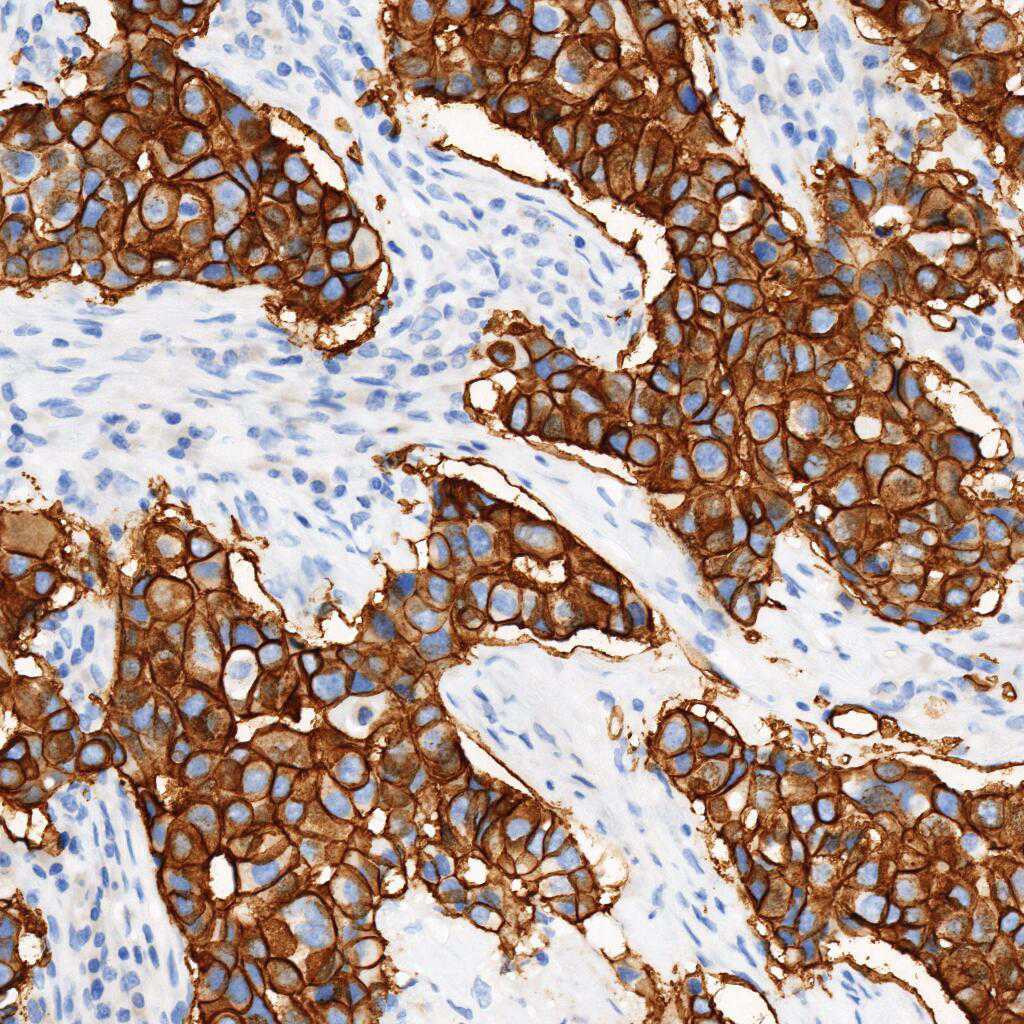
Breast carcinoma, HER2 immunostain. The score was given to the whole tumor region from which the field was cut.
The region scores 3+, a score defined as strong, complete circumferential membrane staining in more than 10% of tumor cells. The result is positive.